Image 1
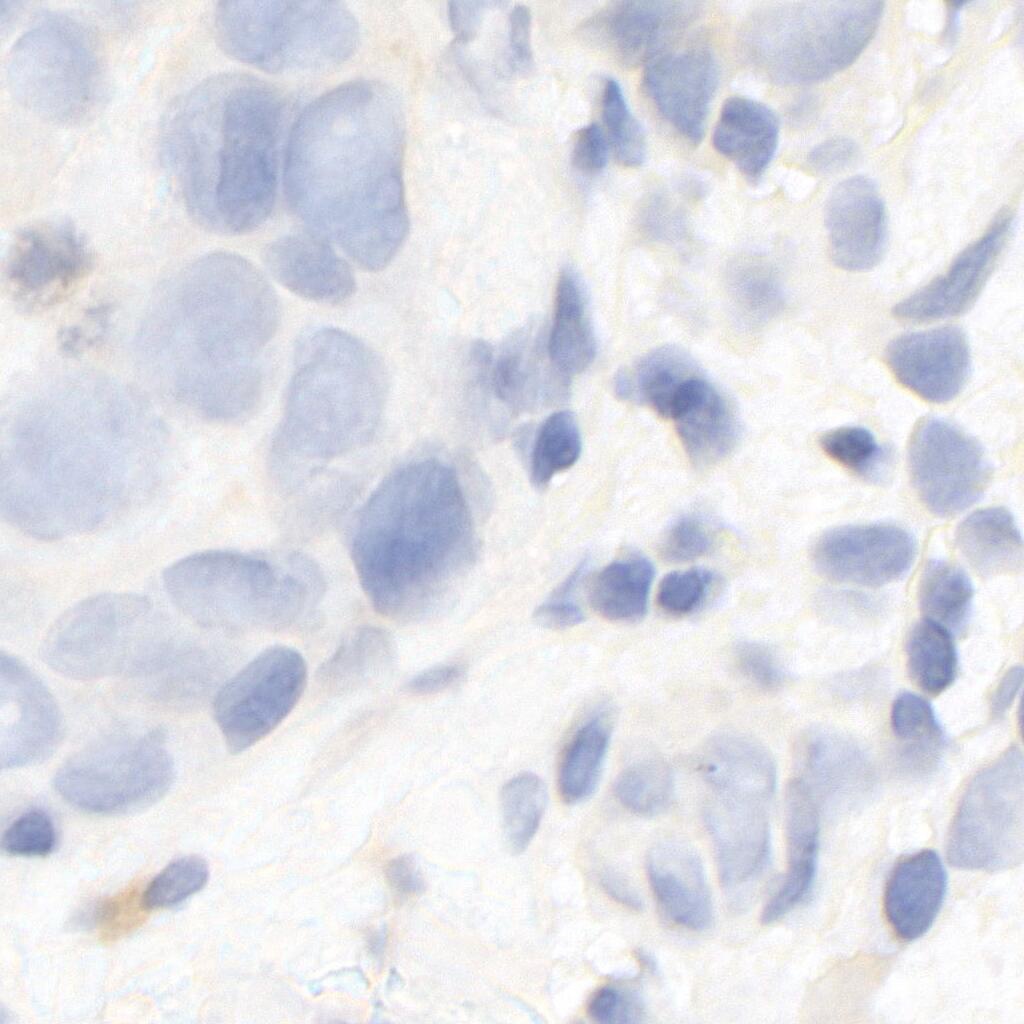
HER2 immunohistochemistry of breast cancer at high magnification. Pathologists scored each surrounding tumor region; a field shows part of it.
The region scores 0, which is negative. One field does not decide a patient's score, which is read over all tumor cells in the specimen.
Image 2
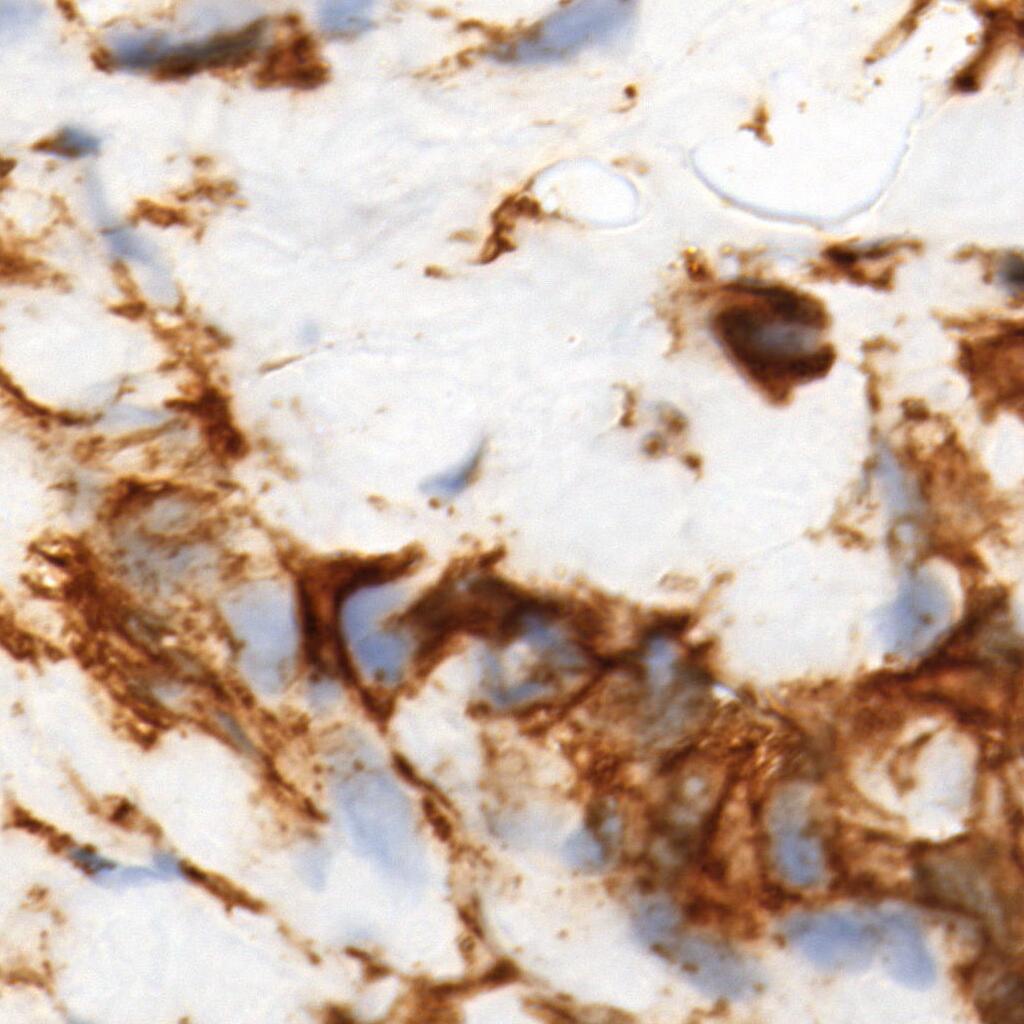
The region scores 3+, a score defined as intense, complete circumferential membrane staining in over 10% of tumor cells. The result is positive.
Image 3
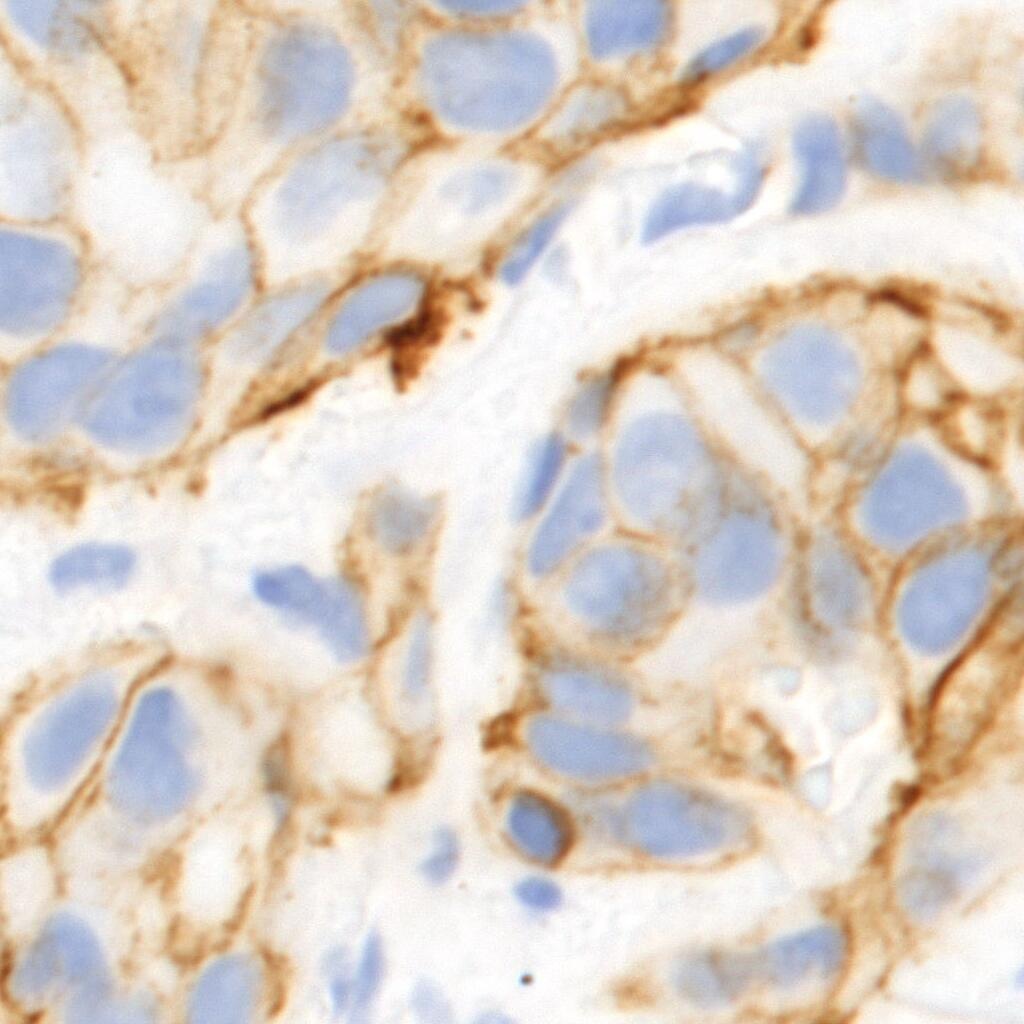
HER2 score of the region: 2+ (equivocal).